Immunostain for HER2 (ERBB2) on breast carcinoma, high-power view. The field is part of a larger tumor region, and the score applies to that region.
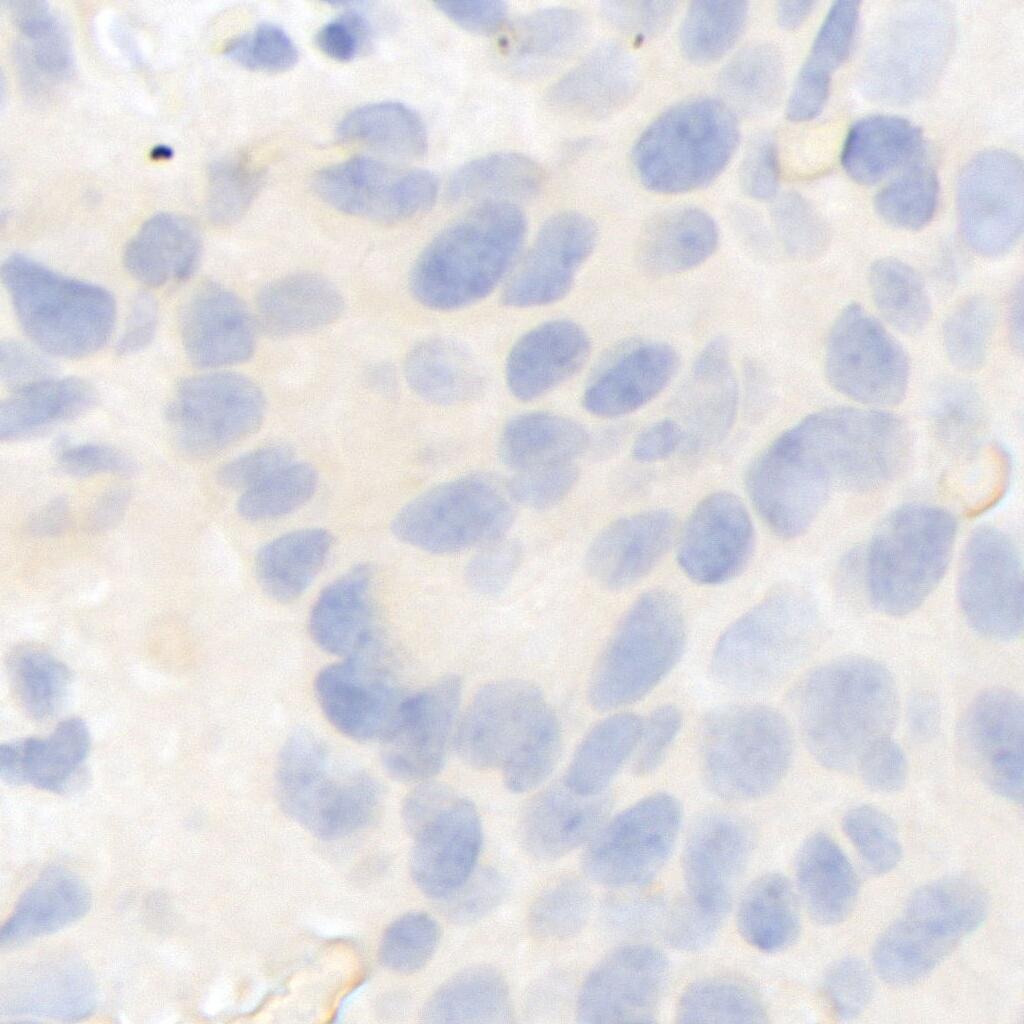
{"region_her2_ihc_score": "0", "interpretation": "negative"}